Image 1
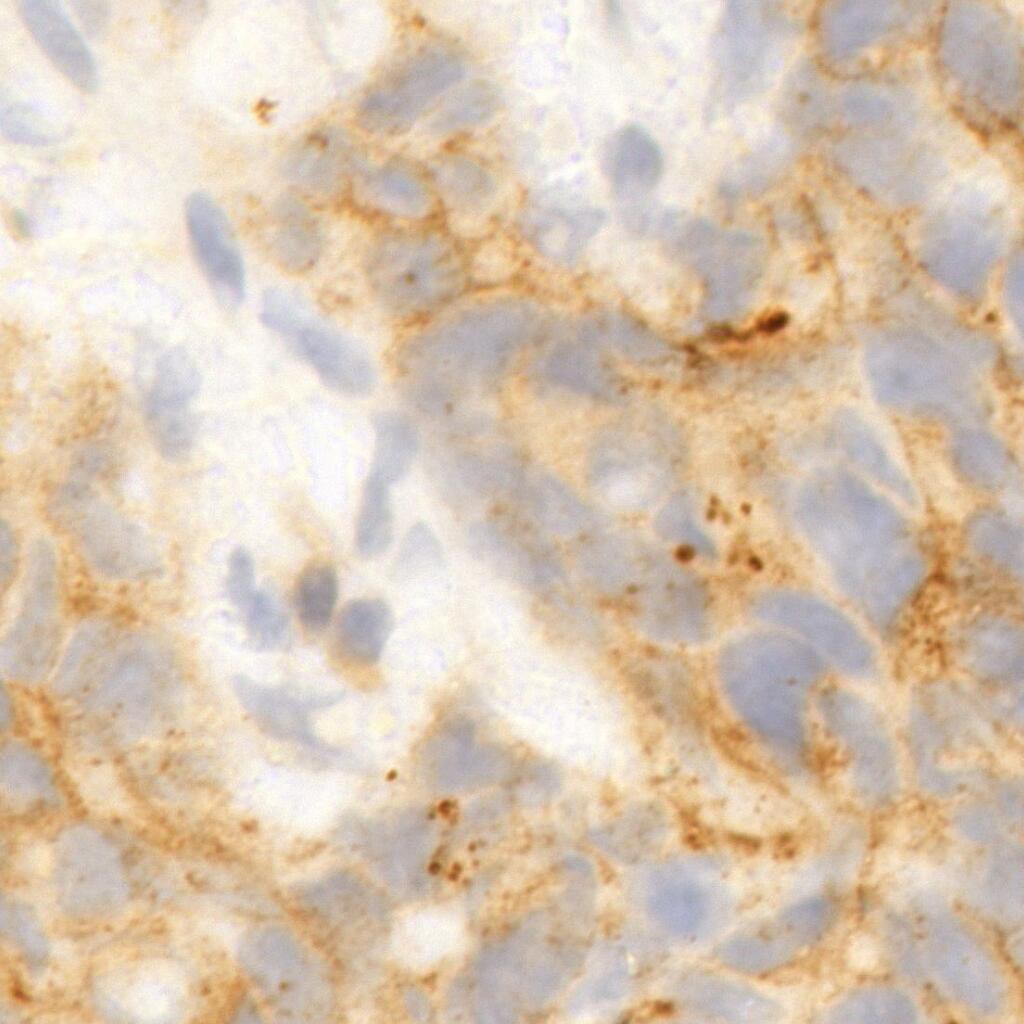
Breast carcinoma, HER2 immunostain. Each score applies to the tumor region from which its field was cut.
Region's HER2 IHC score: 1+
Interpretation: negative
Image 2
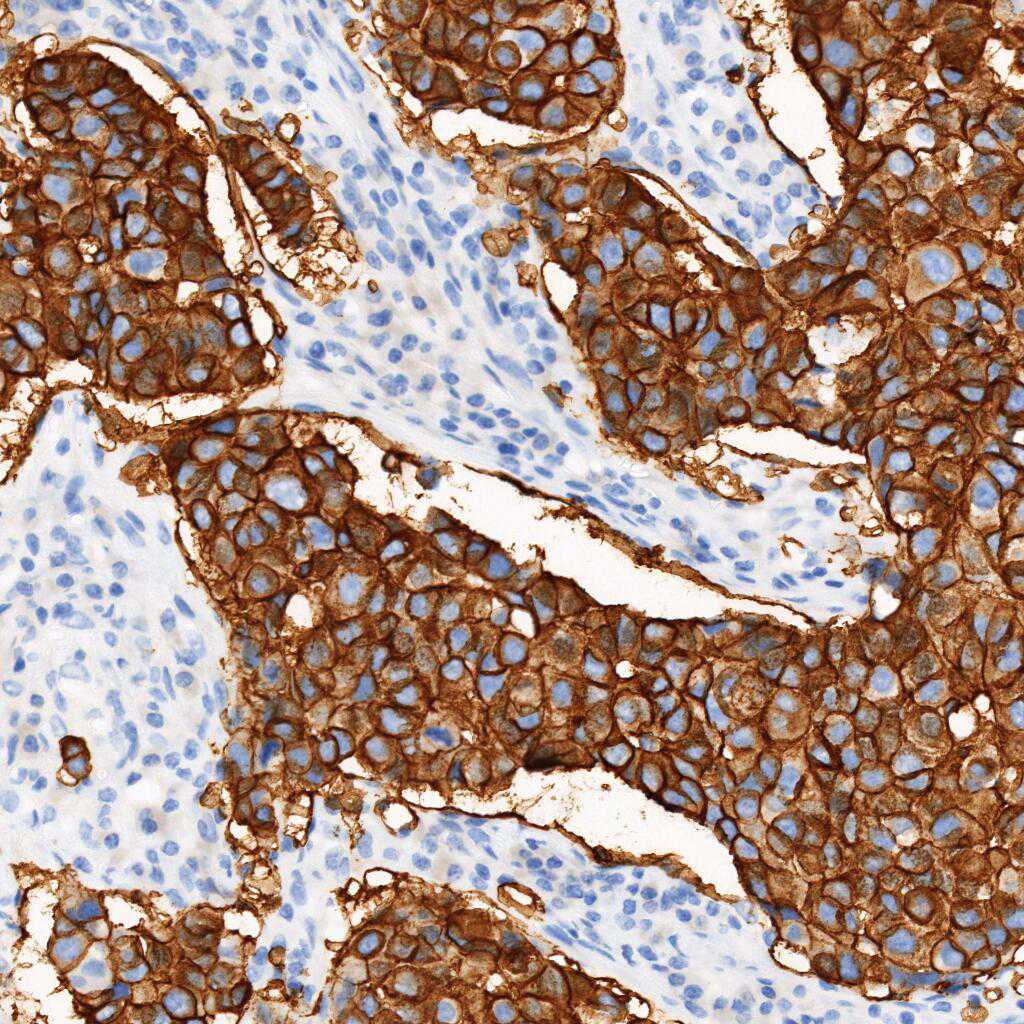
IHC score of the tumor region: 3+
Interpretation: positive